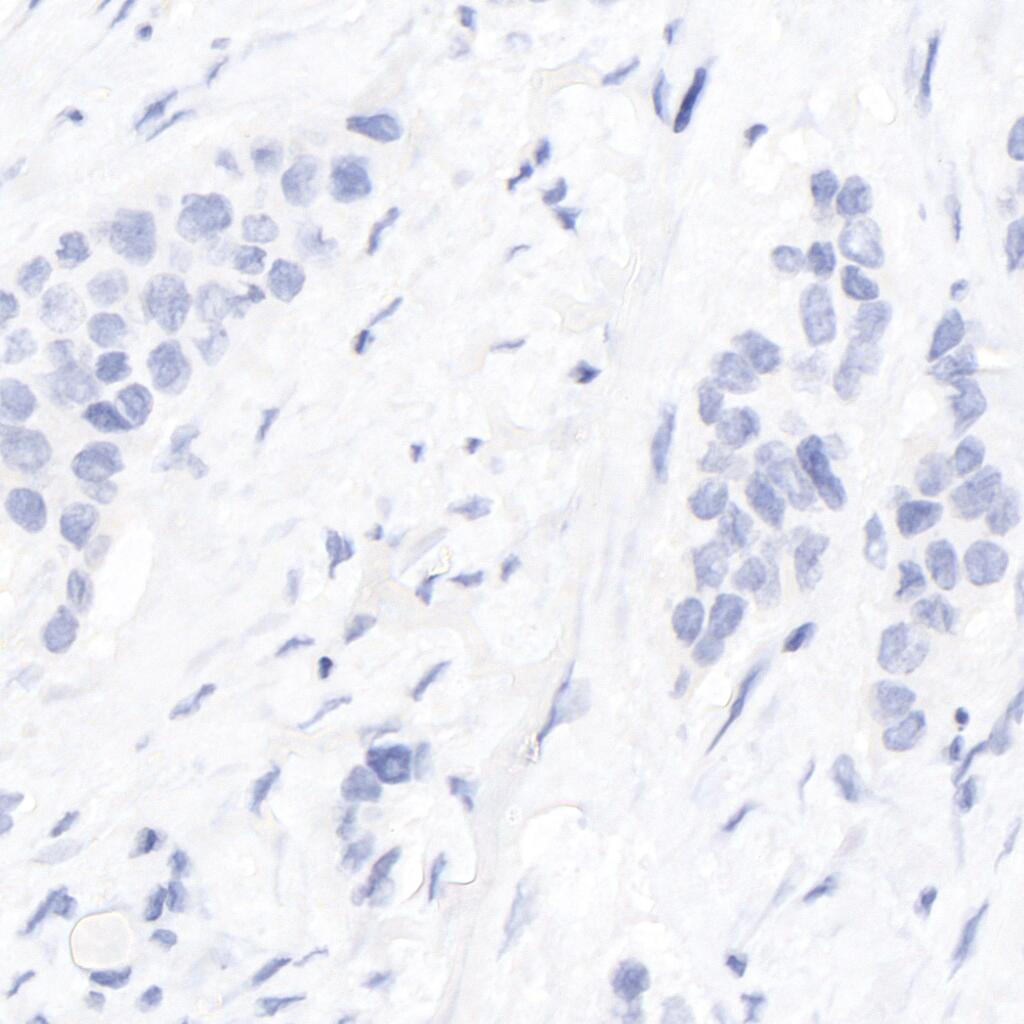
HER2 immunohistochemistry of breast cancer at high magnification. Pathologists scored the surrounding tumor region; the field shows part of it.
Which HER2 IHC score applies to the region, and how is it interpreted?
The region is negative for HER2 by immunohistochemistry (score 0).